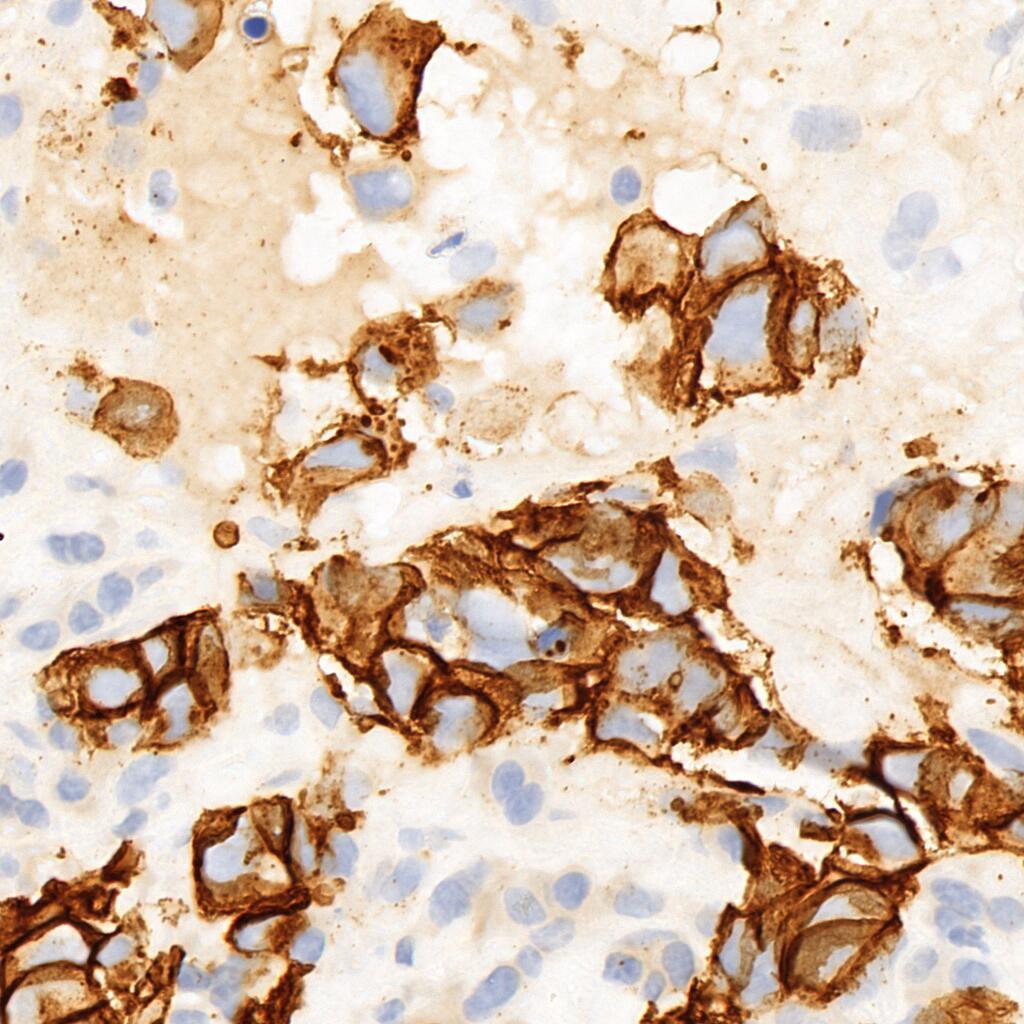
HER2 IHC of a breast tumor.
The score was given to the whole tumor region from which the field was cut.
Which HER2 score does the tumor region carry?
The region scores 3+, which is positive.